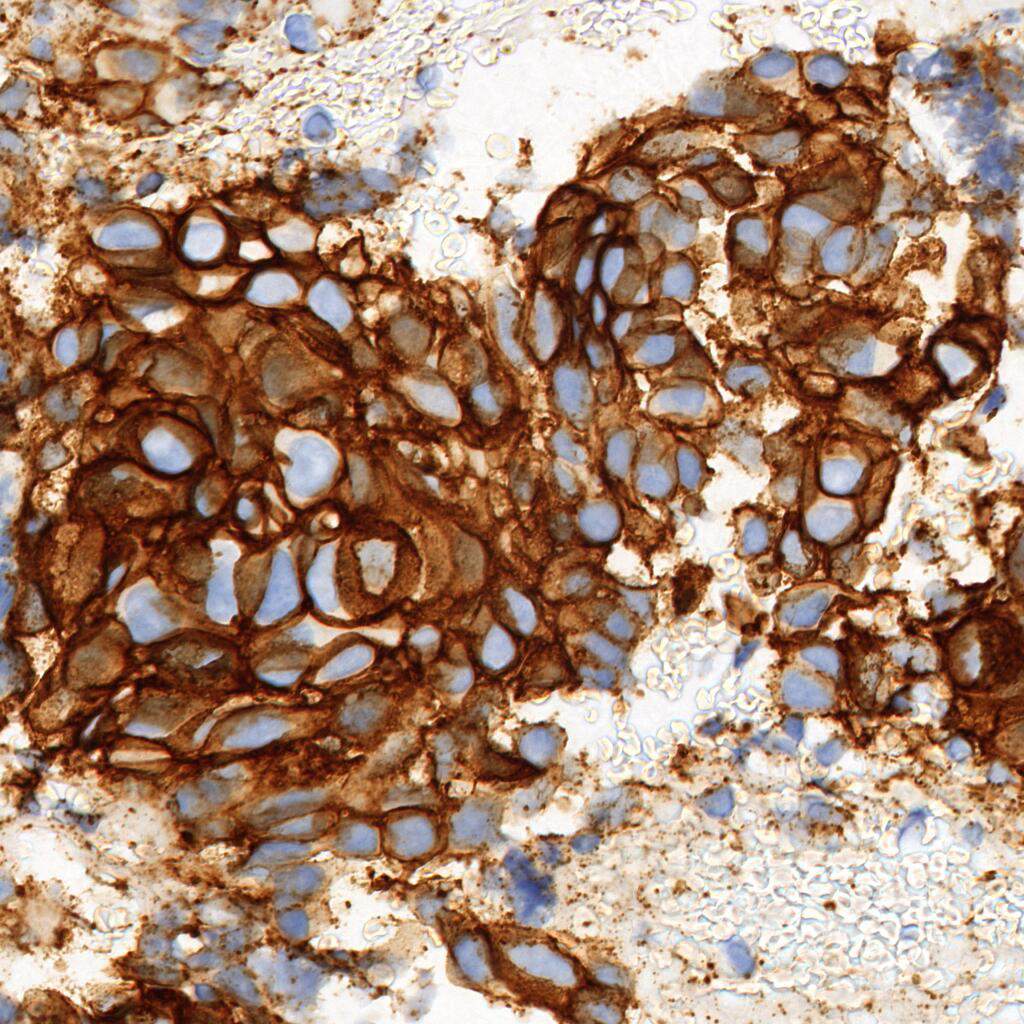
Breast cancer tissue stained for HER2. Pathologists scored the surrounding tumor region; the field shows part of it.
IHC score of the tumor region: 3+
Interpretation: positive